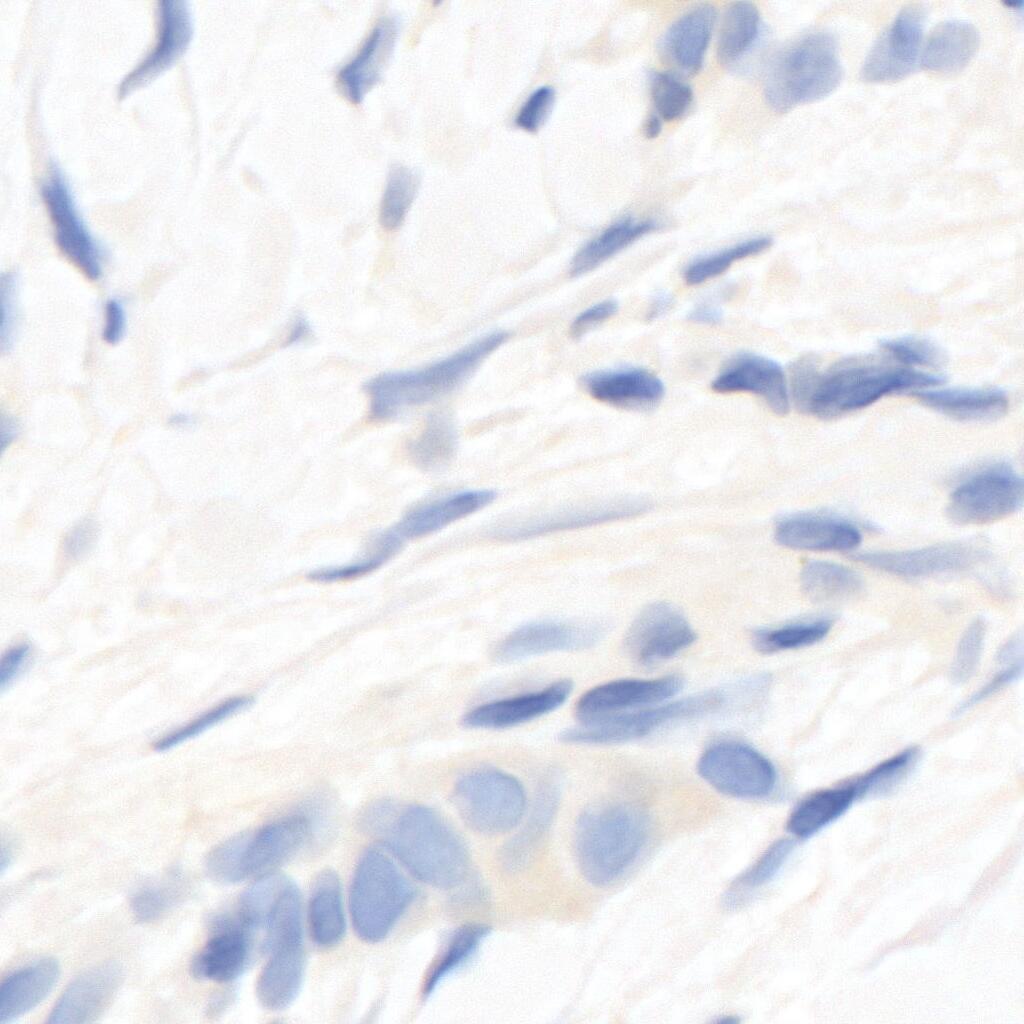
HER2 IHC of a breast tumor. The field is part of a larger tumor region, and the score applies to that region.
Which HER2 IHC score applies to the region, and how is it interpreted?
The region scores 0, which is negative.